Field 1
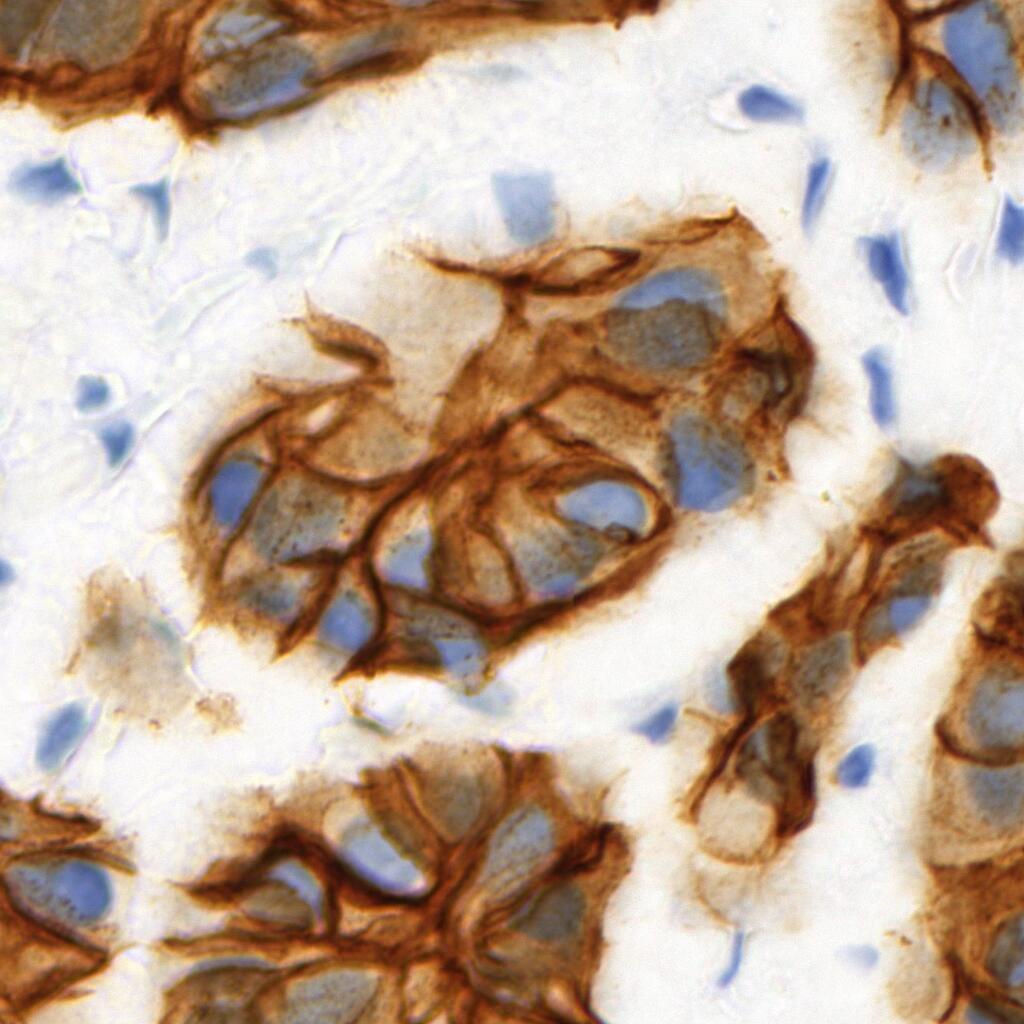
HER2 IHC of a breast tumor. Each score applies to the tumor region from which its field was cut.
Region's HER2 IHC score: 3+, positive. This score means strong, complete circumferential membrane staining in more than 10% of tumor cells.
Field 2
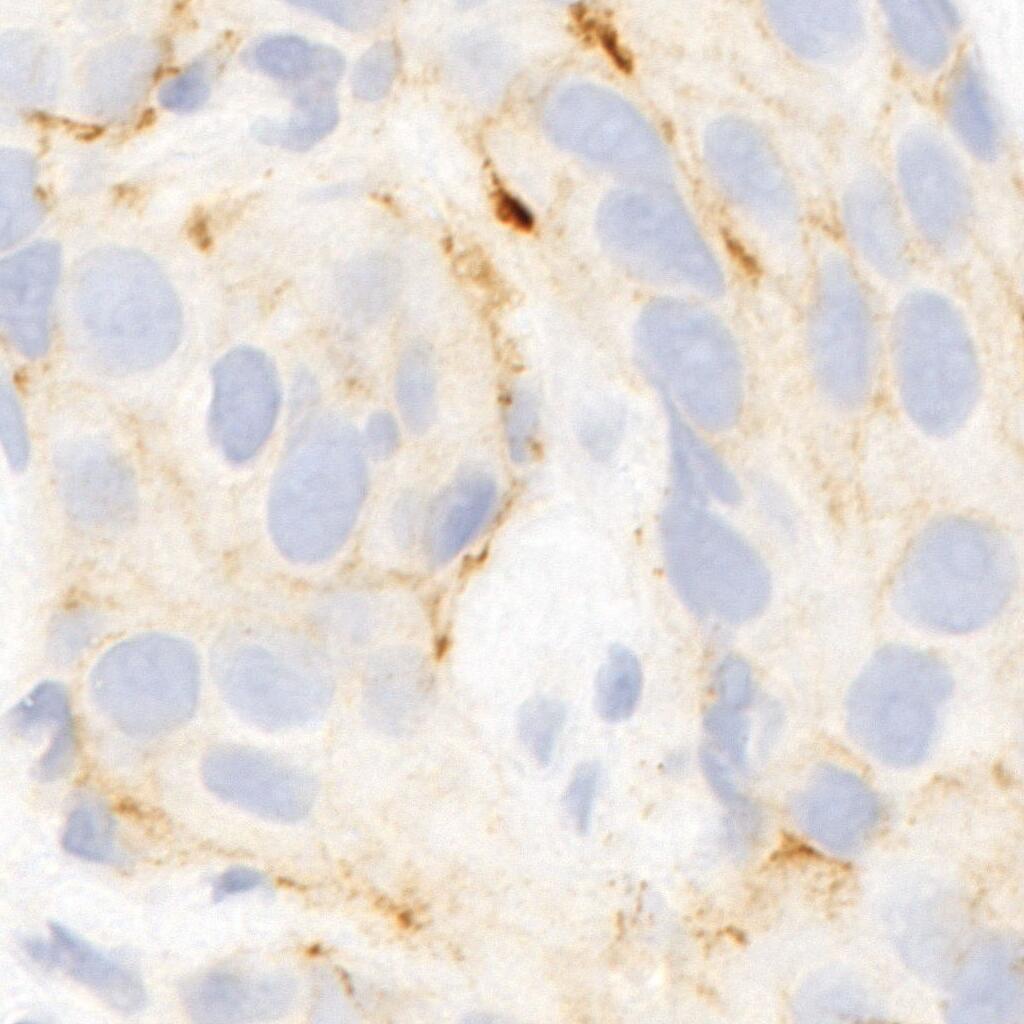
The region is negative for HER2 by immunohistochemistry (score 1+).
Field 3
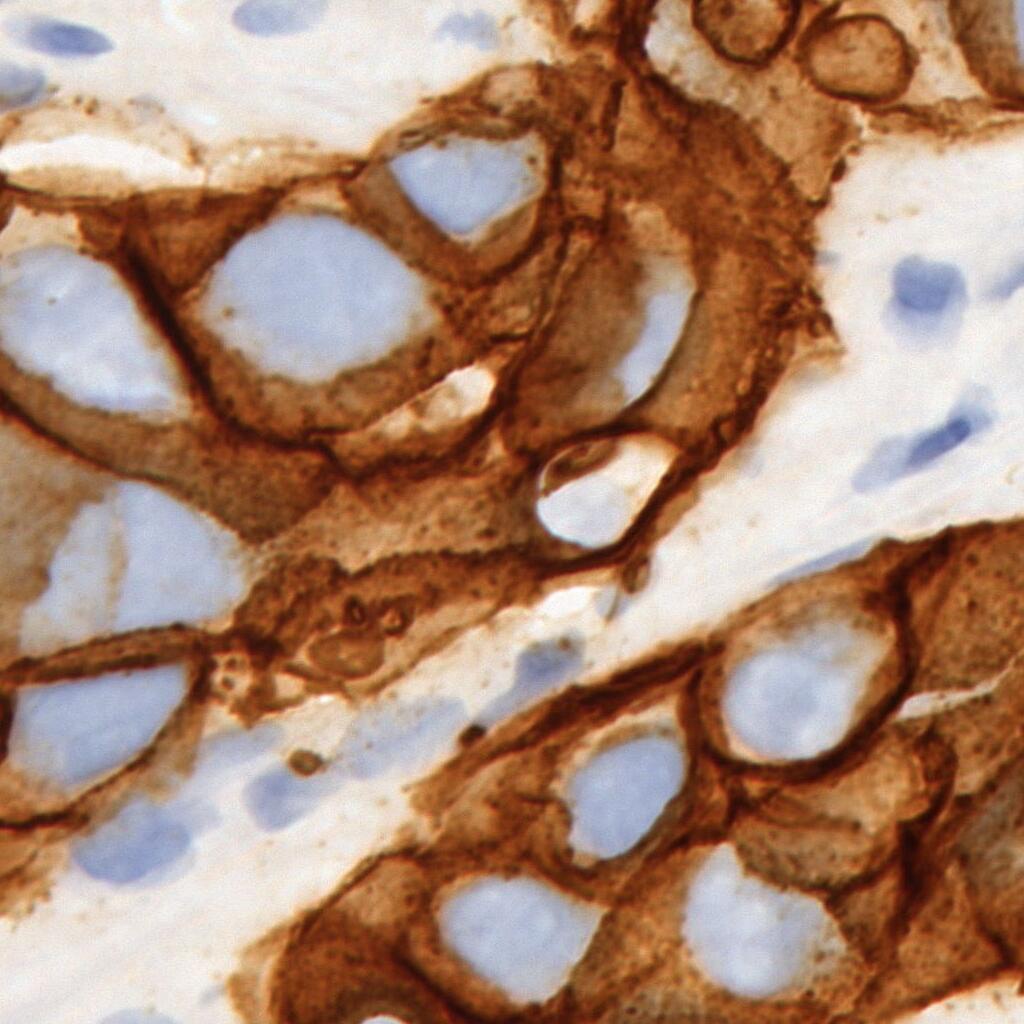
The region scores 3+, a score defined as intense, complete circumferential membrane staining in over 10% of tumor cells. The result is positive.
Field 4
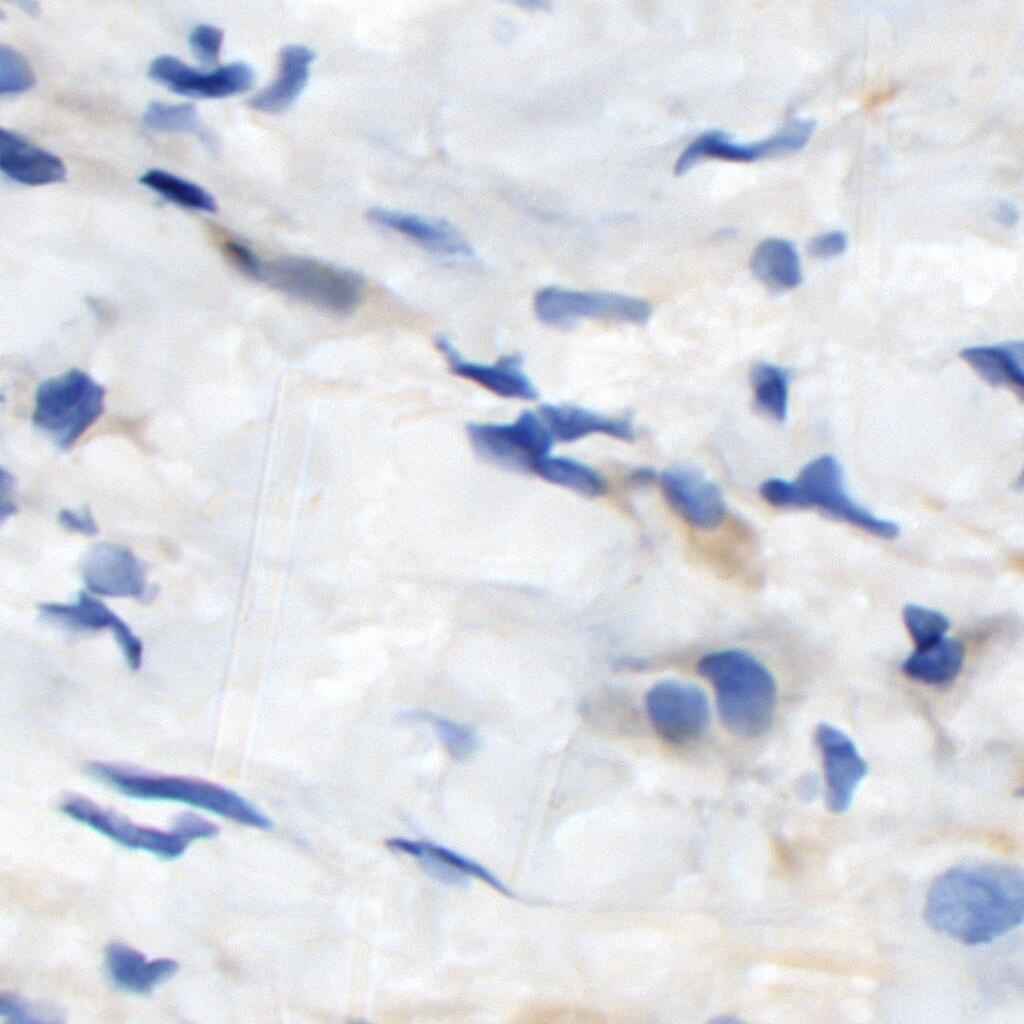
The region scores 0, which is negative.